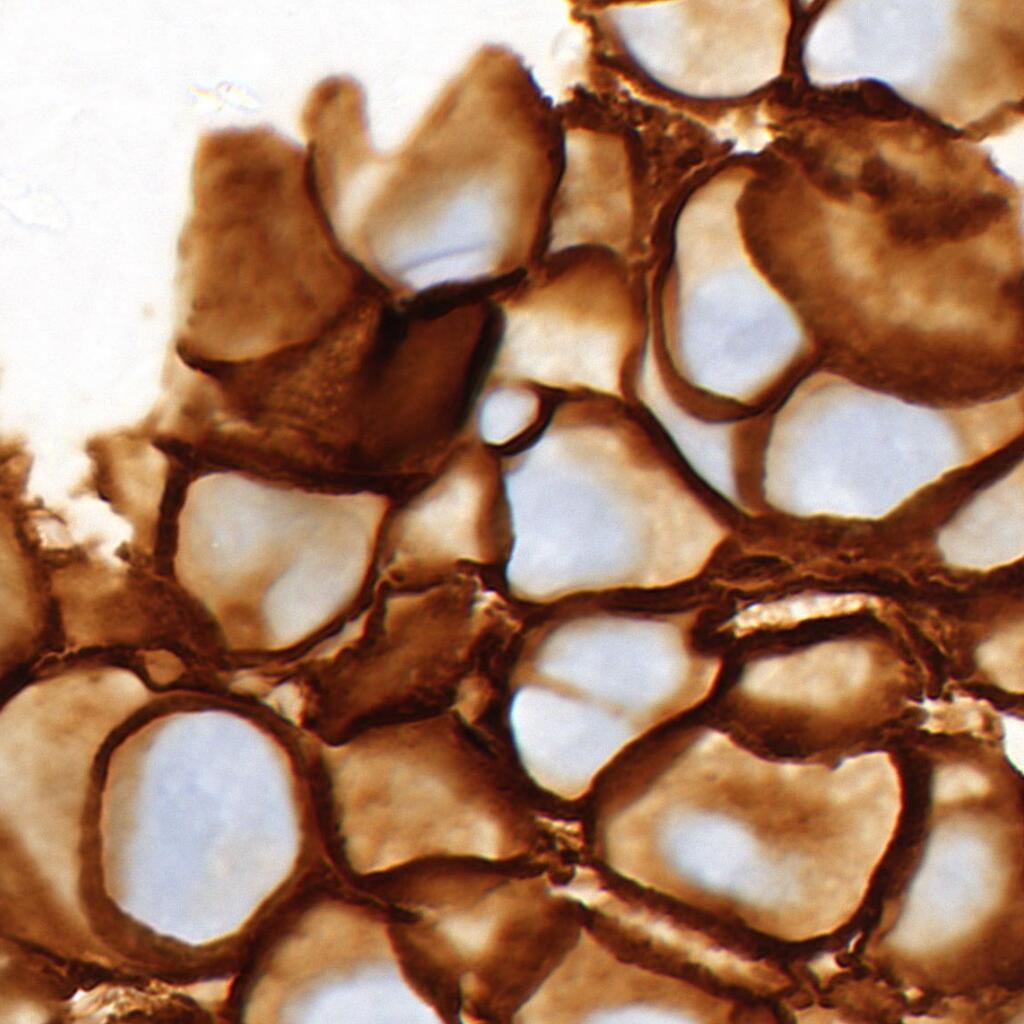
Immunostain for HER2 (ERBB2) on breast carcinoma, high-power view.
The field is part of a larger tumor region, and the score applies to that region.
{"region_her2_score": "3+", "interpretation": "positive"}